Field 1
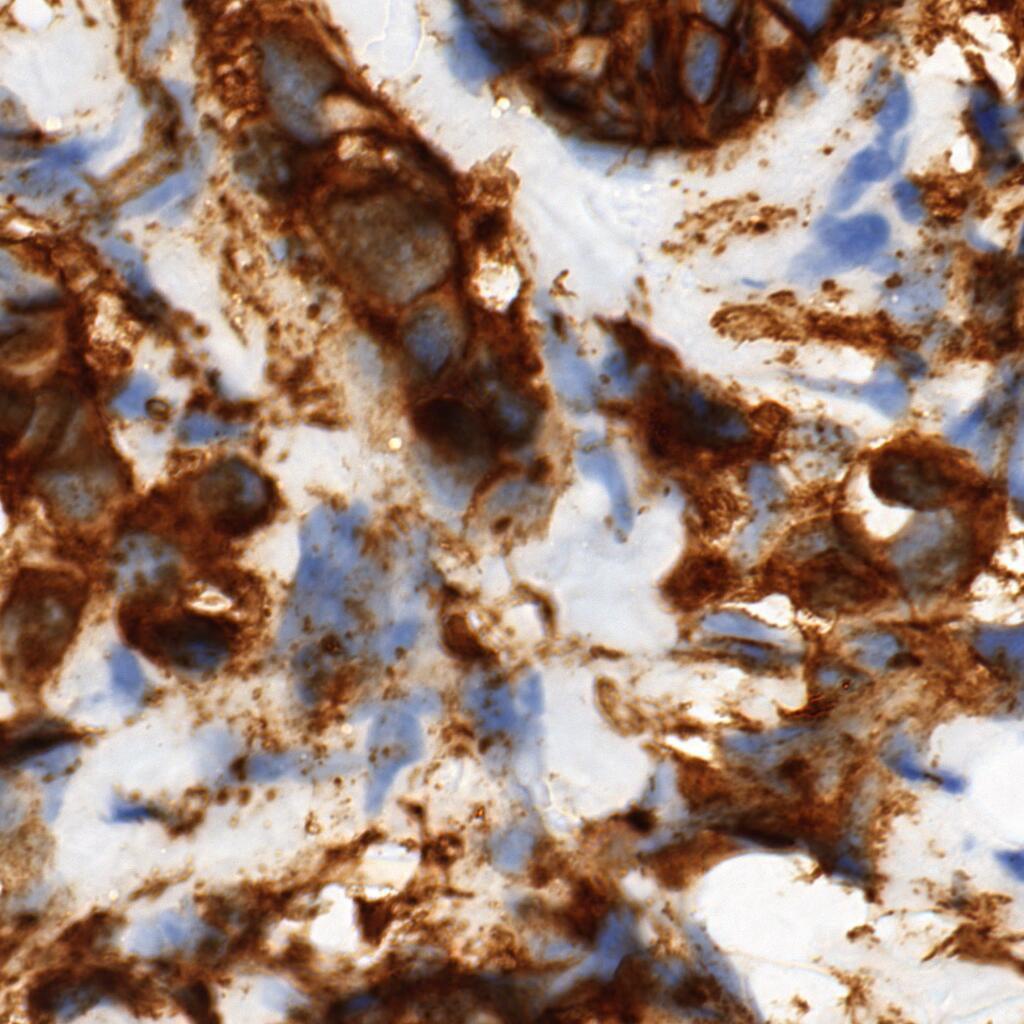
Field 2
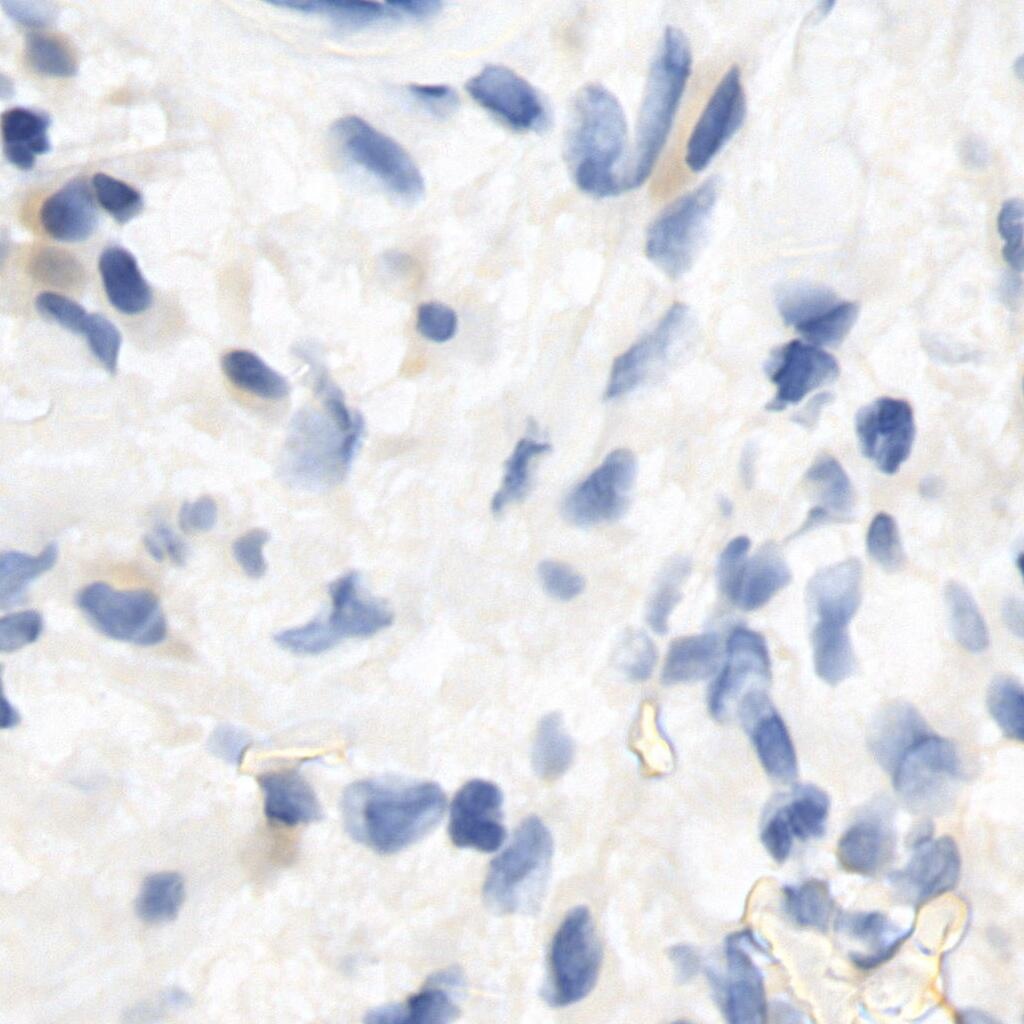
HER2 immunohistochemistry of breast cancer at high magnification.
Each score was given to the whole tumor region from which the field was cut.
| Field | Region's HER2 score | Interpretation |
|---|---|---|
| 1 | 3+ | positive |
| 2 | 0 | negative |